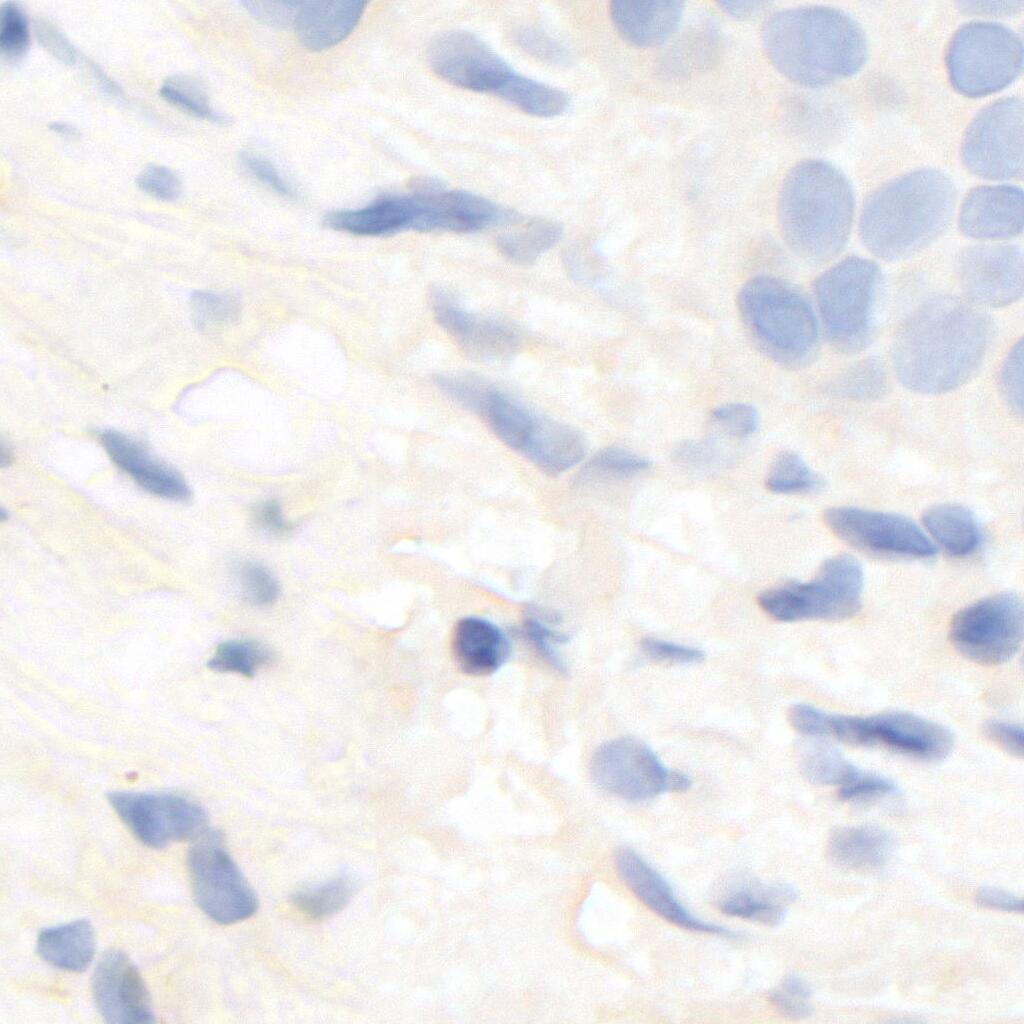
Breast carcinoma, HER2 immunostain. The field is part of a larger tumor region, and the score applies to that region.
Region's HER2 IHC score: 0
Interpretation: negative